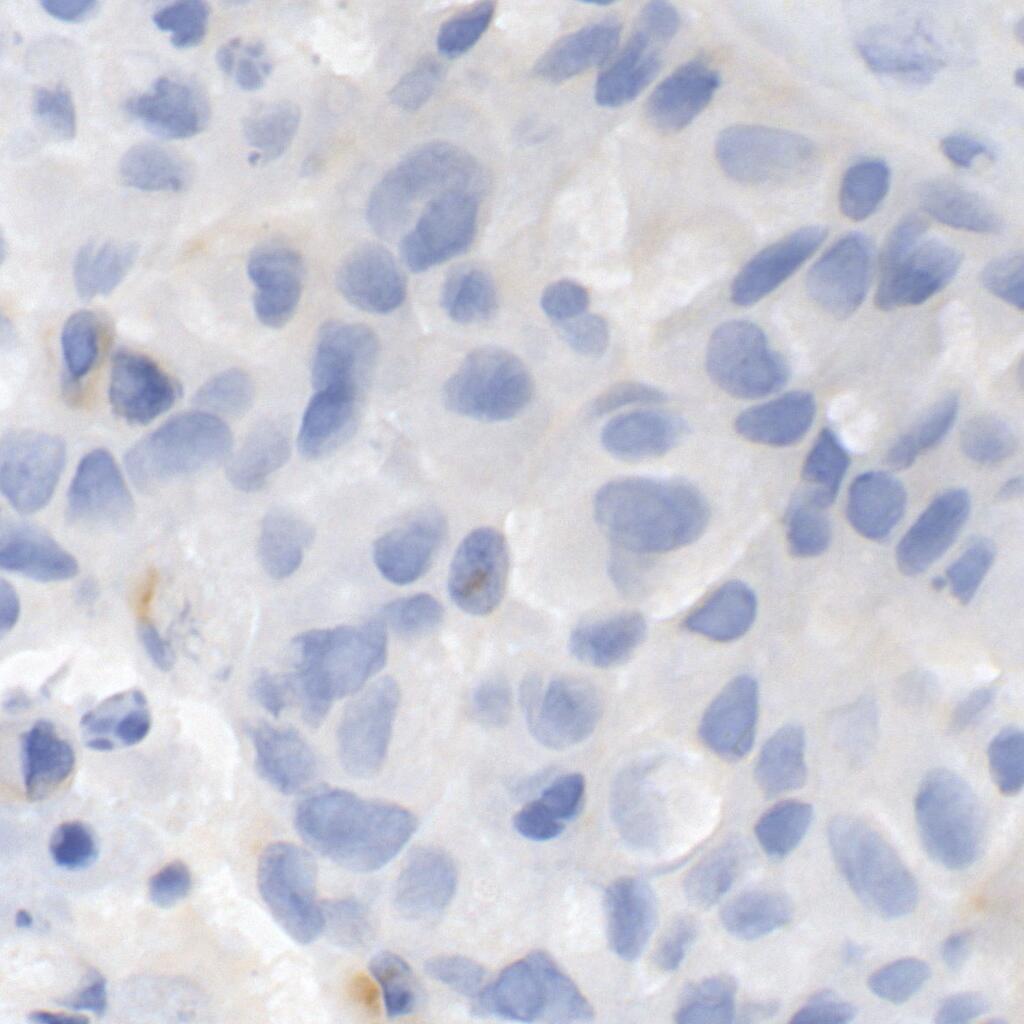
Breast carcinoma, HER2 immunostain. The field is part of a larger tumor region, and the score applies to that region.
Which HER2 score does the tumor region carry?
IHC score of the tumor region: 0, negative.